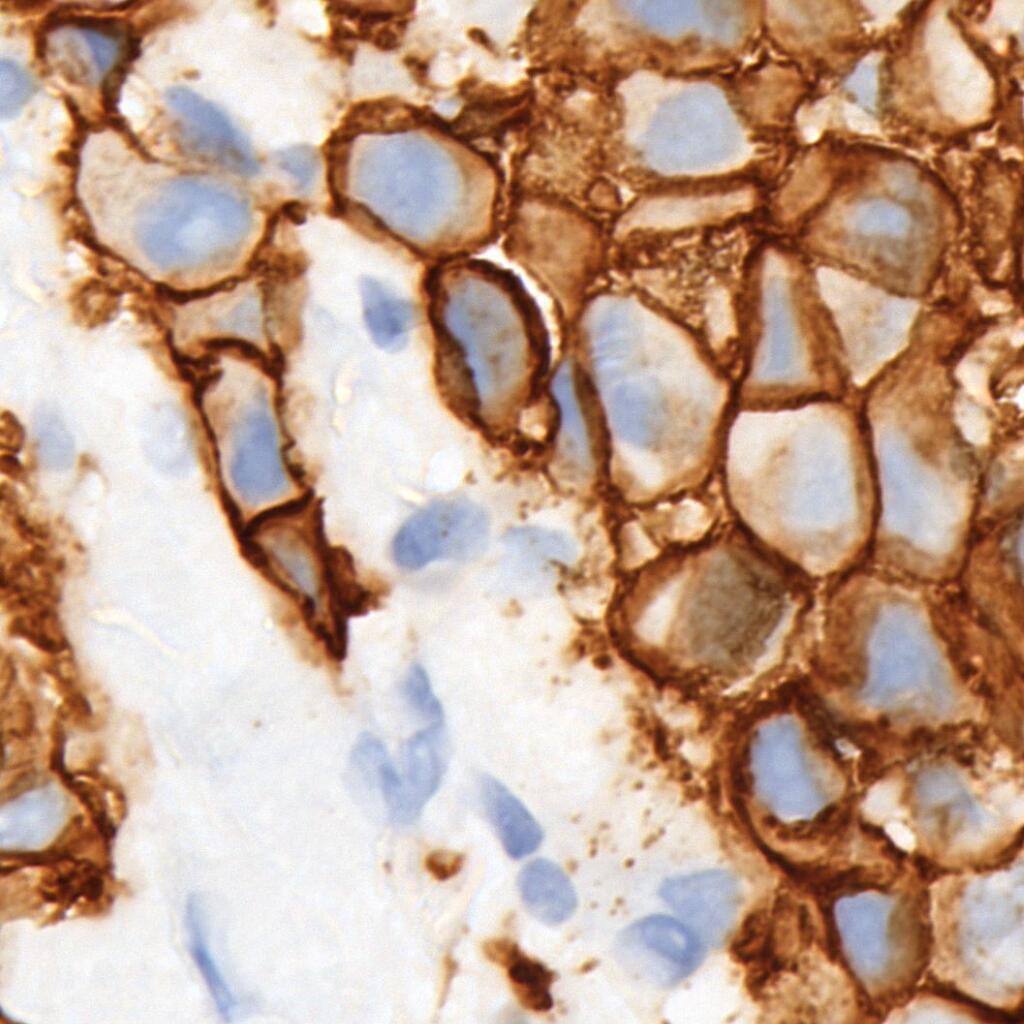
Breast cancer tissue stained for HER2.
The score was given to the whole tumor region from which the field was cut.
The region scores 3+, which is positive.